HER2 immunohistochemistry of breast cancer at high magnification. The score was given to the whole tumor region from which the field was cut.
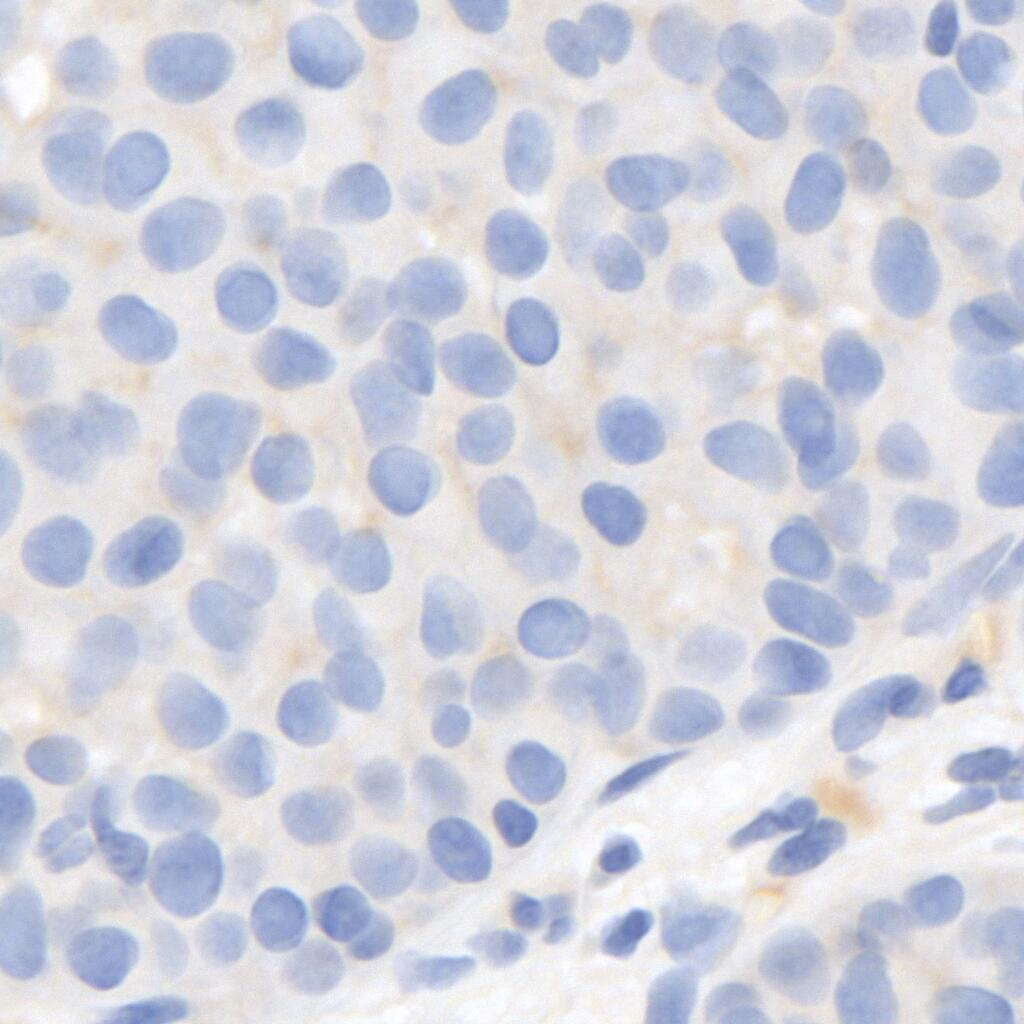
Region's HER2 IHC score: 0
Interpretation: negative